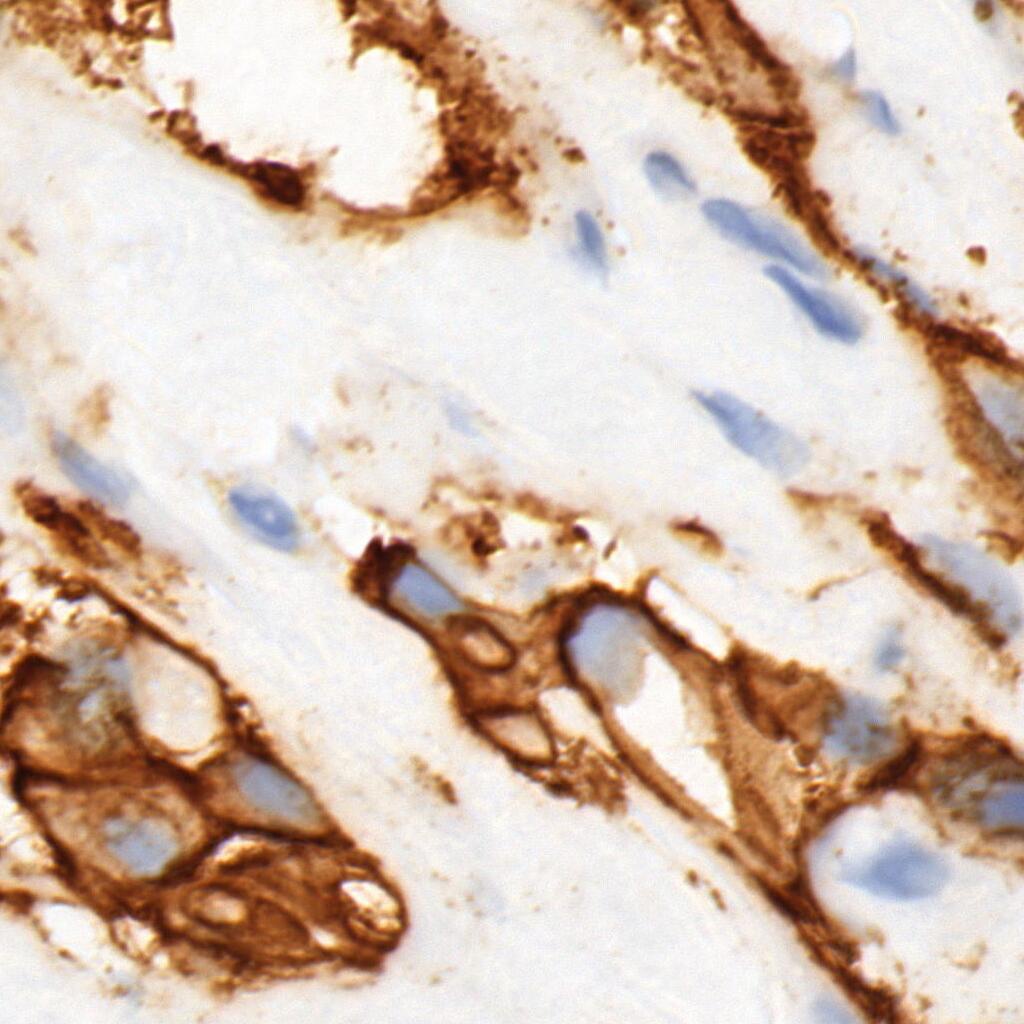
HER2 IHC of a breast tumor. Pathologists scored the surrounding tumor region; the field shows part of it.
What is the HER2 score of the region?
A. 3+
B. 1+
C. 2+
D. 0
A. 3+